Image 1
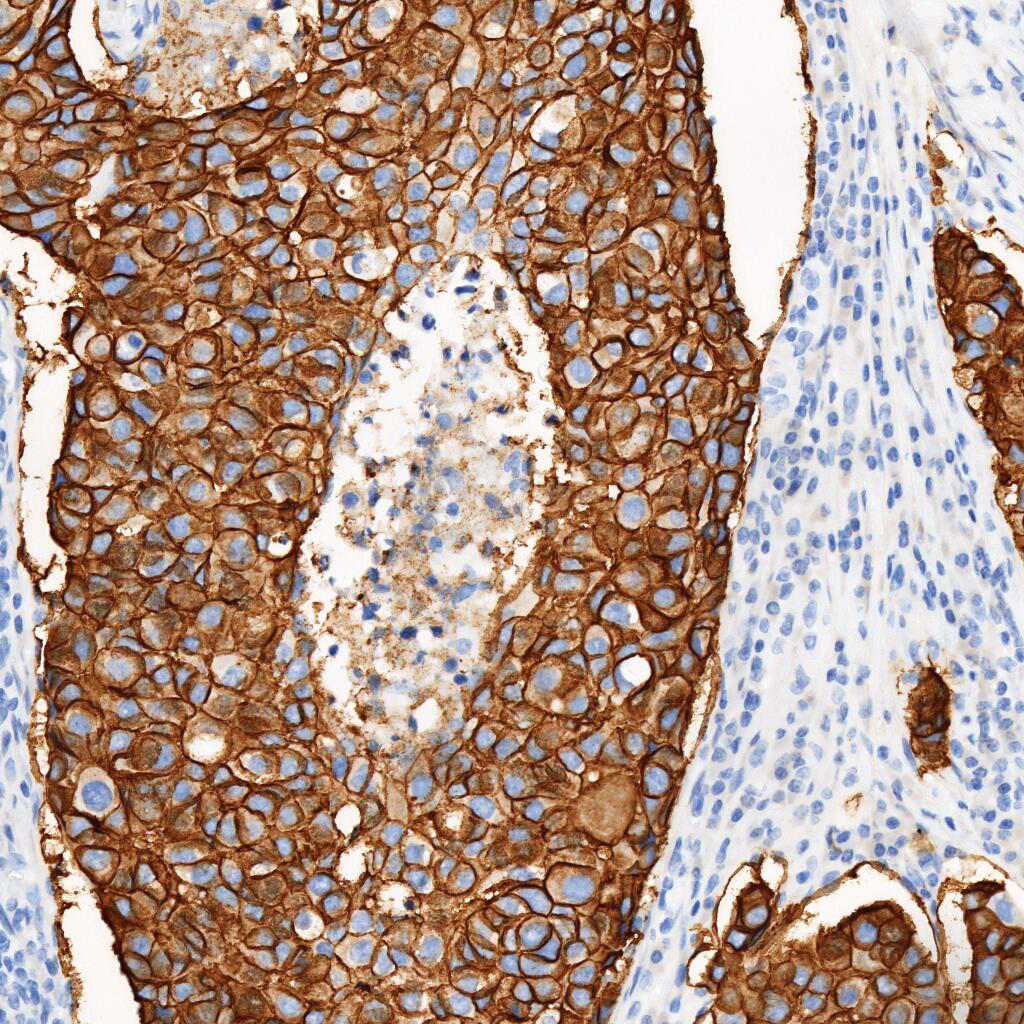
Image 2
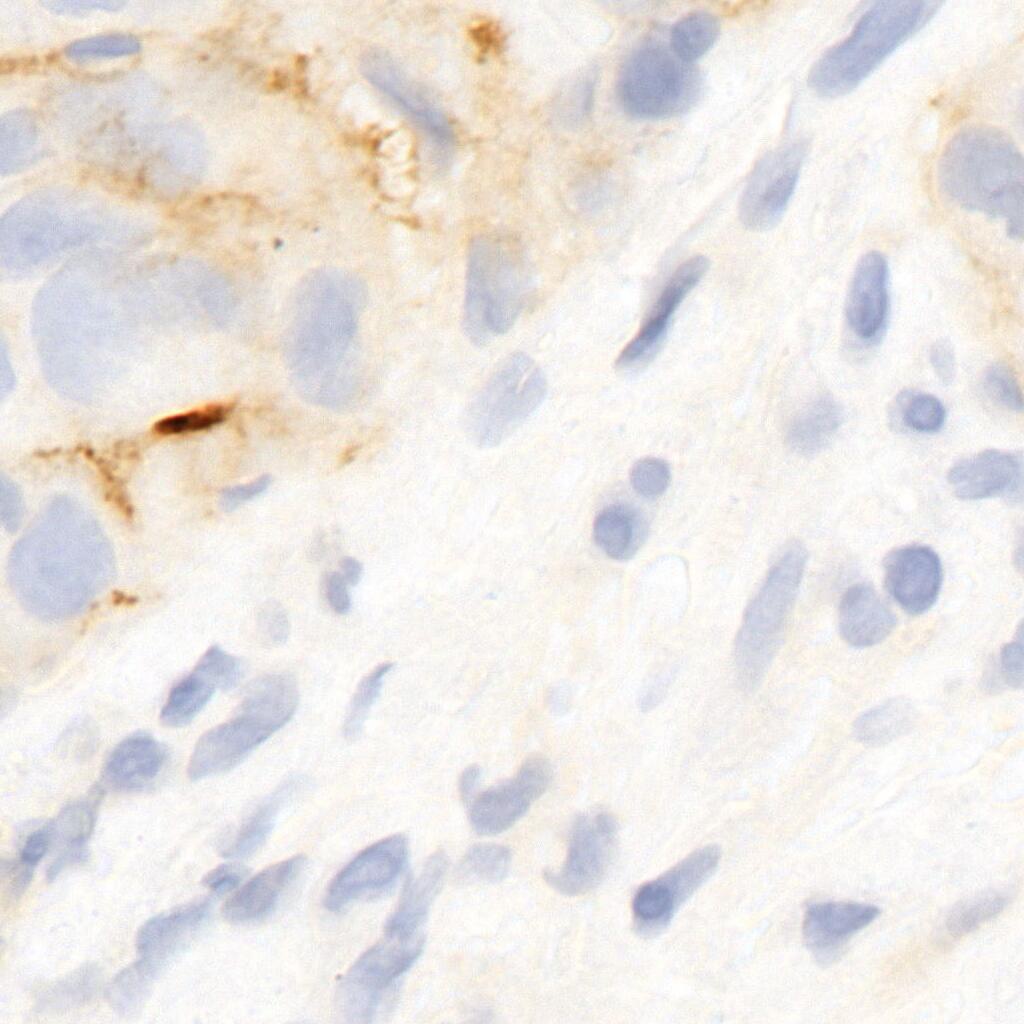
Immunostain for HER2 (ERBB2) on breast carcinoma, high-power view.
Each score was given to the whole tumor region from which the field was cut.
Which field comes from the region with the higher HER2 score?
The region of Image 1 (3+) scores higher than the region of Image 2 (1+).
Image 1: positive.
Image 2: negative.